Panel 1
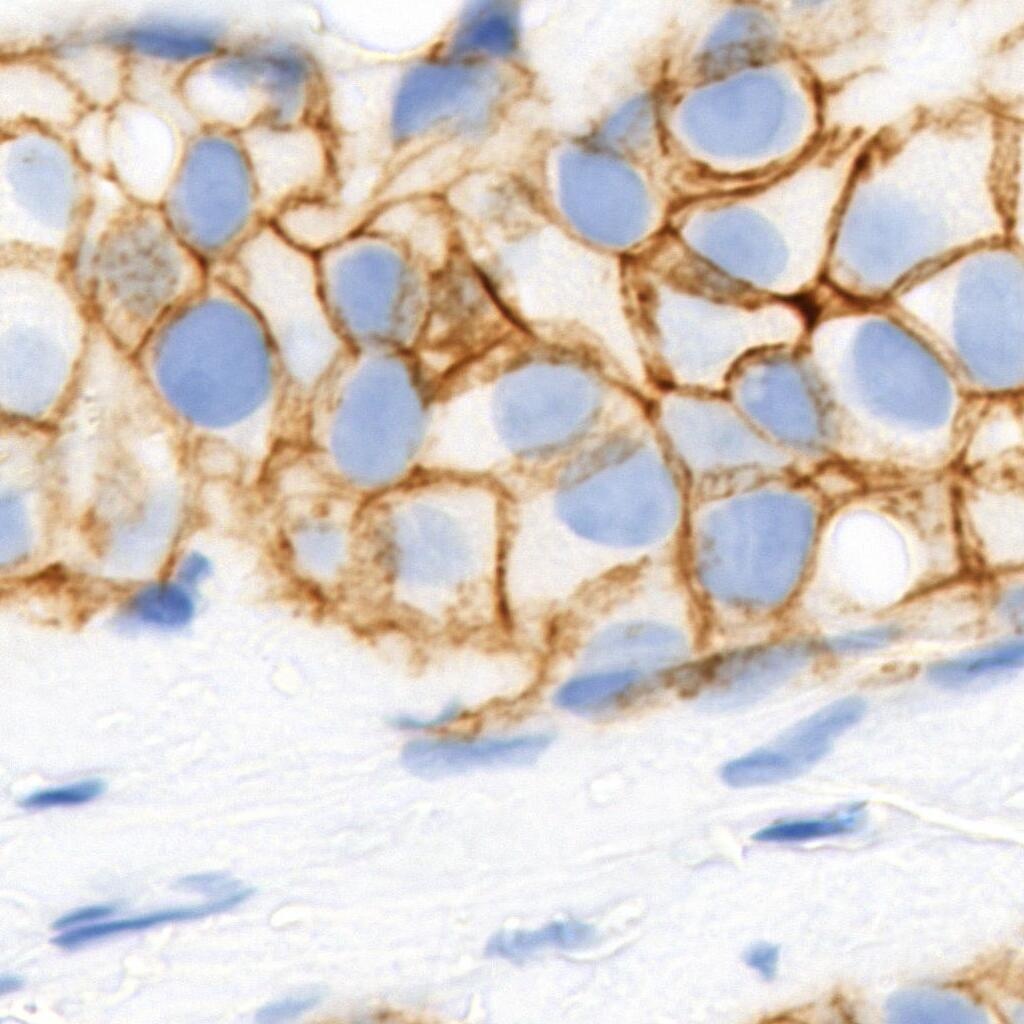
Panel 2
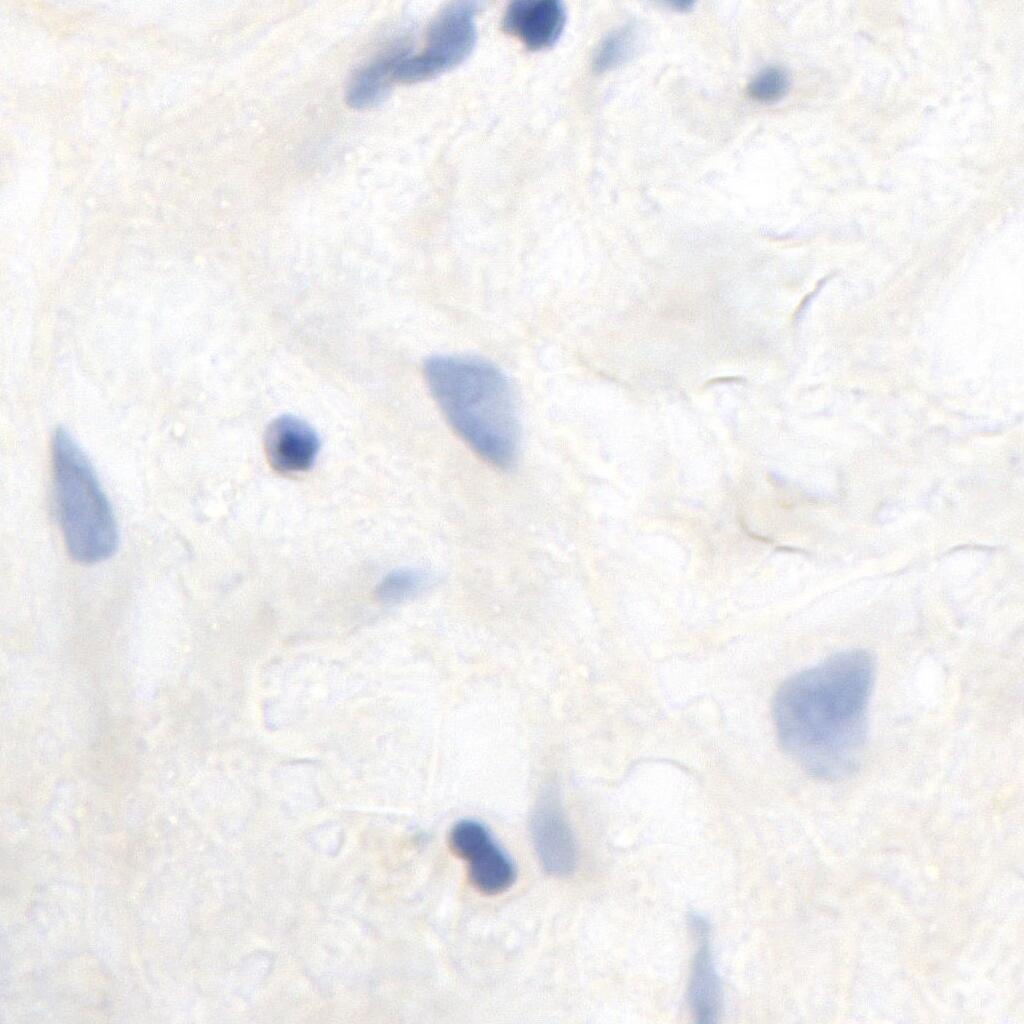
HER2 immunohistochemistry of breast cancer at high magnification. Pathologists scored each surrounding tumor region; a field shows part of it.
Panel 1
IHC score of the tumor region: 2+
Interpretation: equivocal
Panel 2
Region's HER2 IHC score: 0
Interpretation: negative